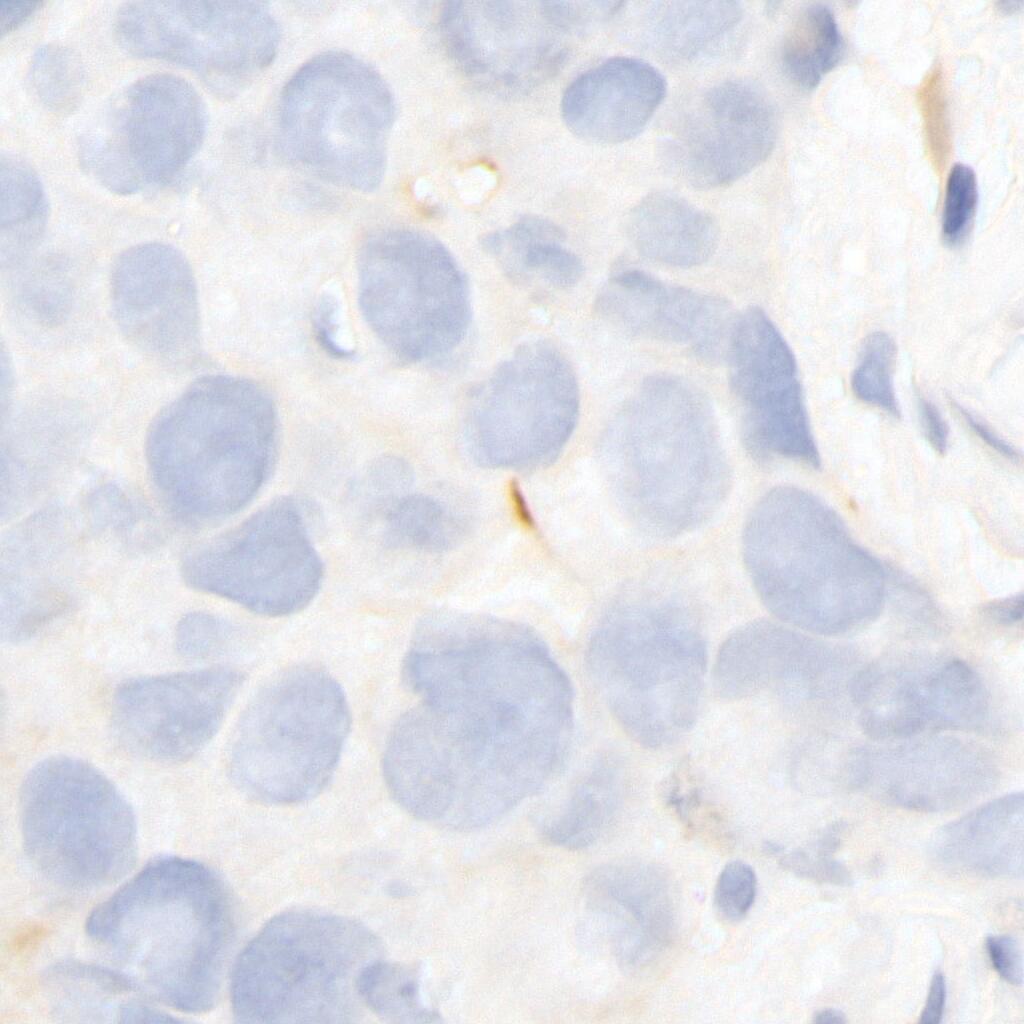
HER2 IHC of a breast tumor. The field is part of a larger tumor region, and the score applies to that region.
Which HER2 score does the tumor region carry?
HER2 score of the region: 0 (negative).